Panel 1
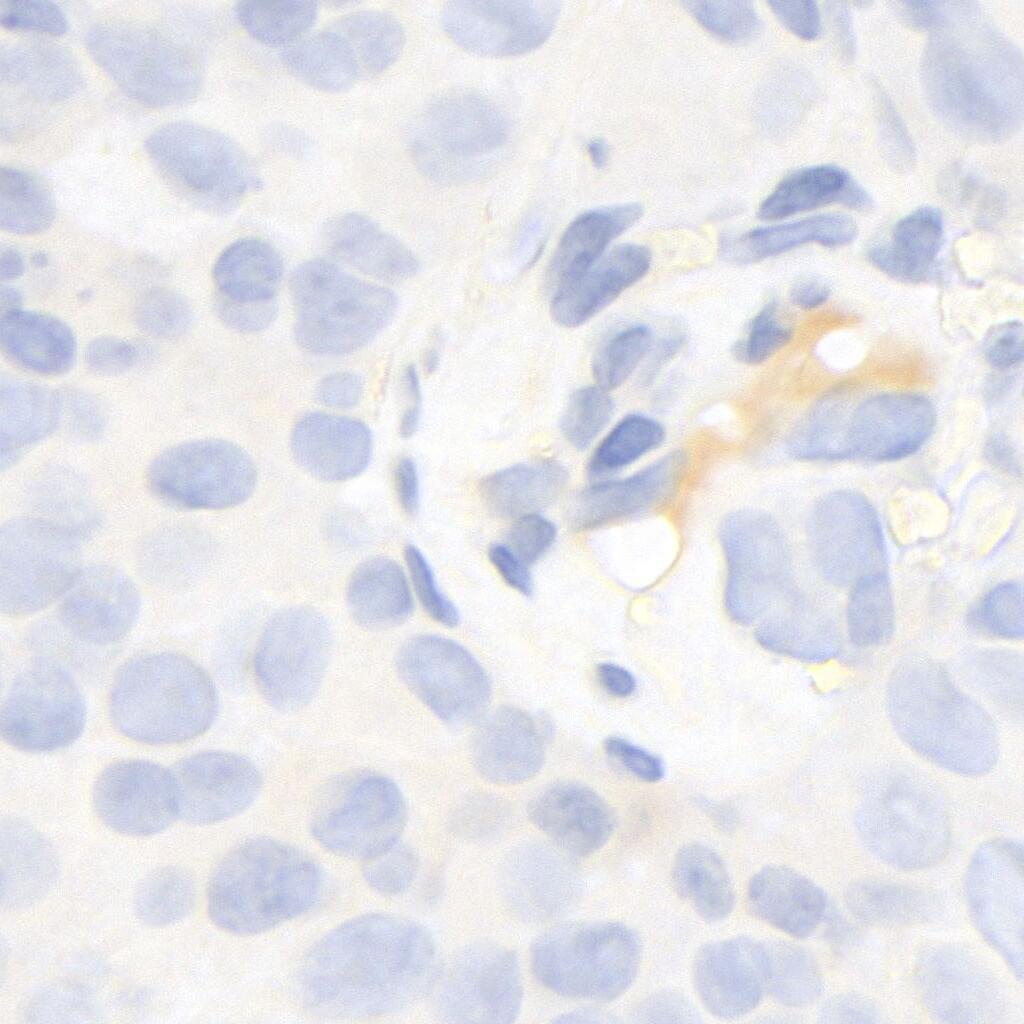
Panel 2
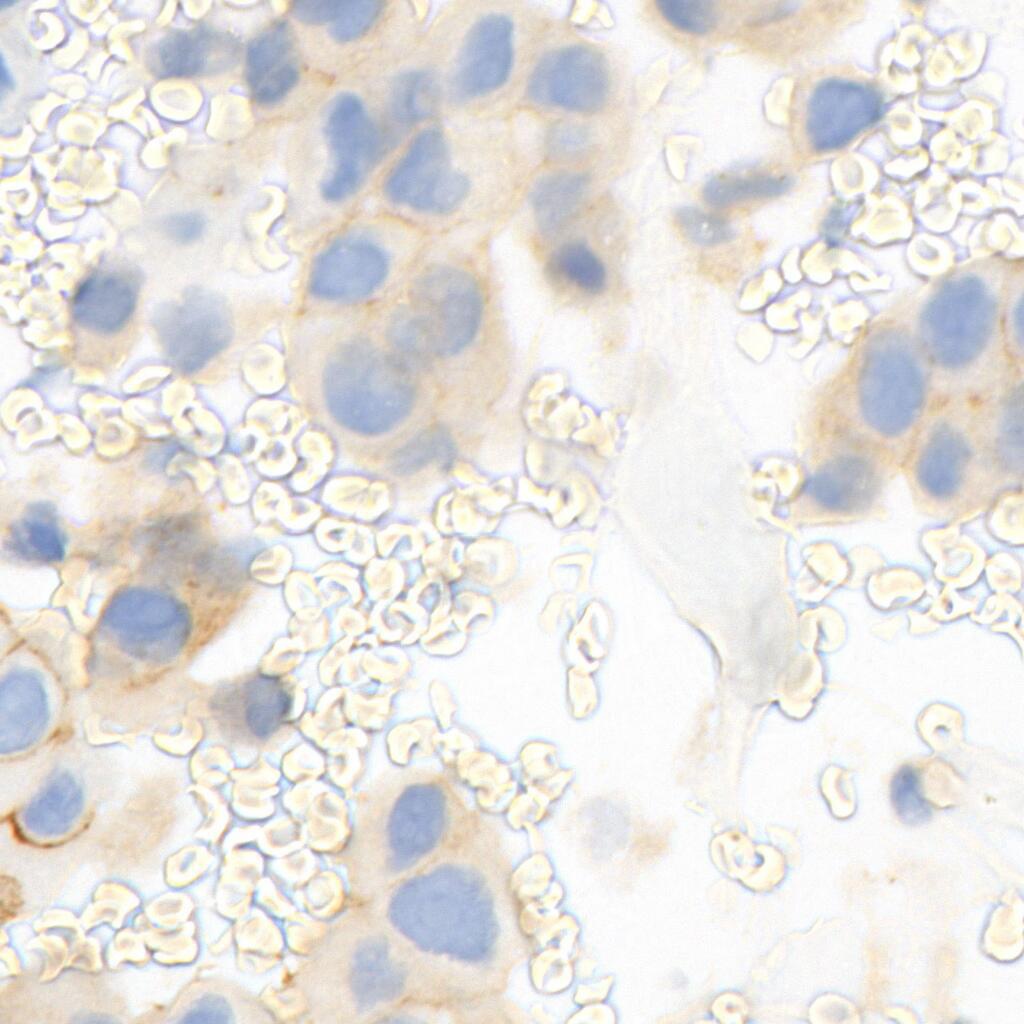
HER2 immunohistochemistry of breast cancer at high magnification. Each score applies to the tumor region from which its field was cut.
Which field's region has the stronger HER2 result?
The region of Panel 2 (1+) scores higher than the region of Panel 1 (0).
Panel 1: negative.
Panel 2: negative.